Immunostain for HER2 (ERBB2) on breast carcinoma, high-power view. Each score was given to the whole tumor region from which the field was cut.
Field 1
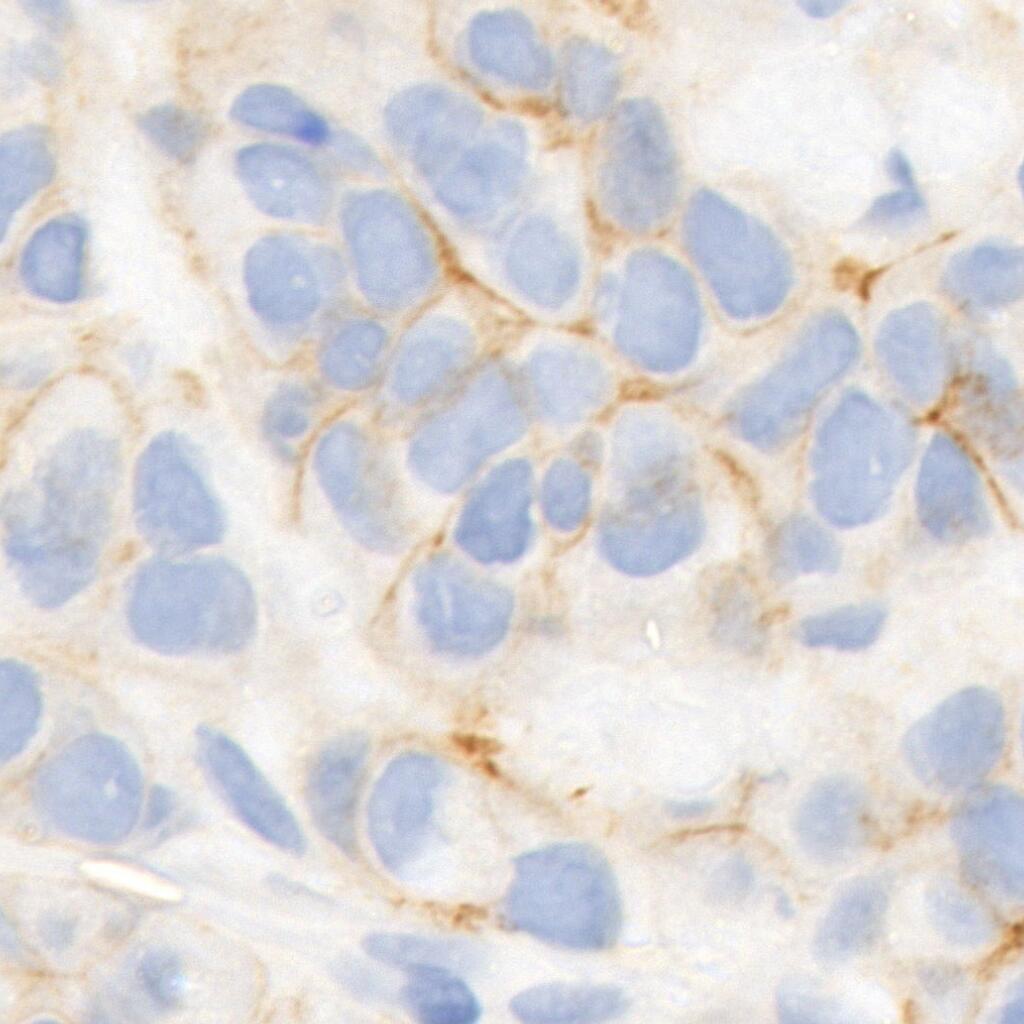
HER2 score of the region: 1+, negative. This score means faint or weak, incomplete membrane staining.
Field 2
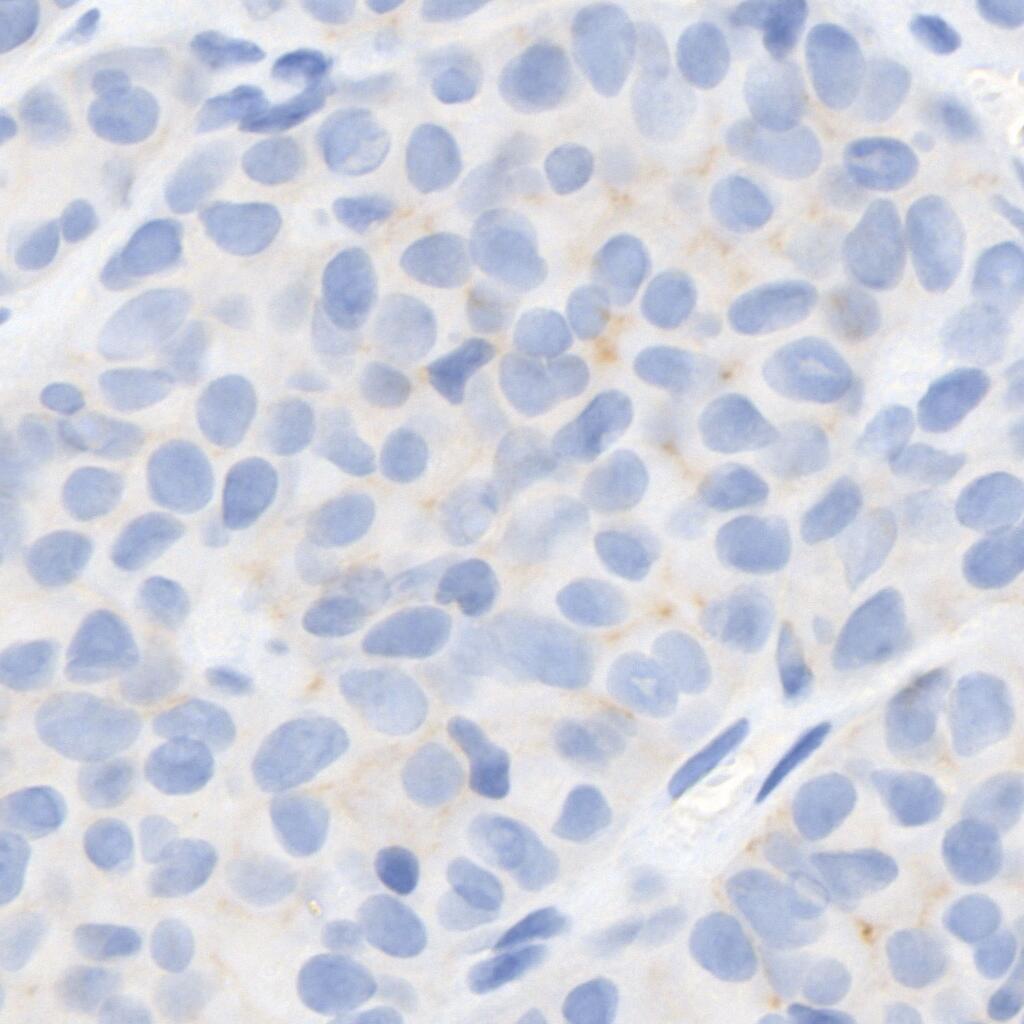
The region is negative for HER2 by immunohistochemistry (score 0).
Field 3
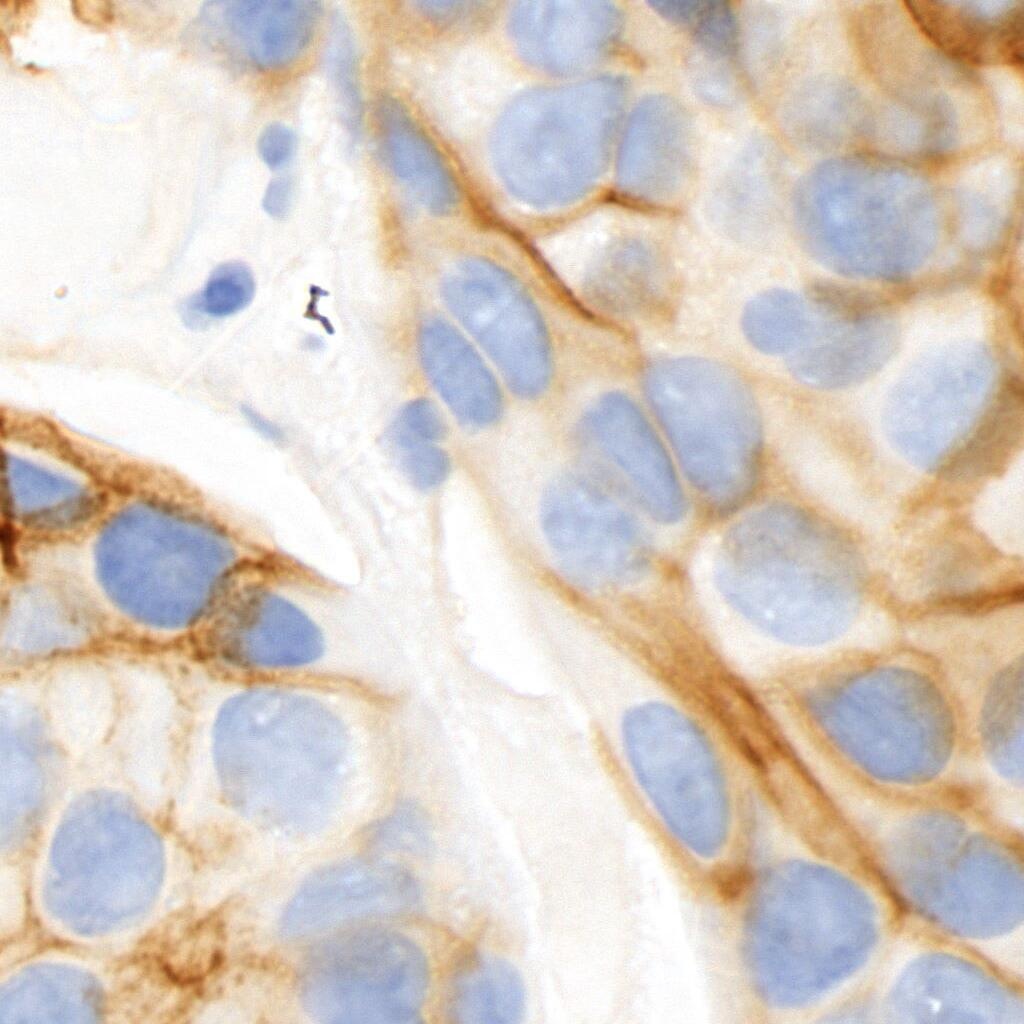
IHC score of the tumor region: 2+, equivocal. This score means weak to moderate complete membrane staining in more than 10% of tumor cells.